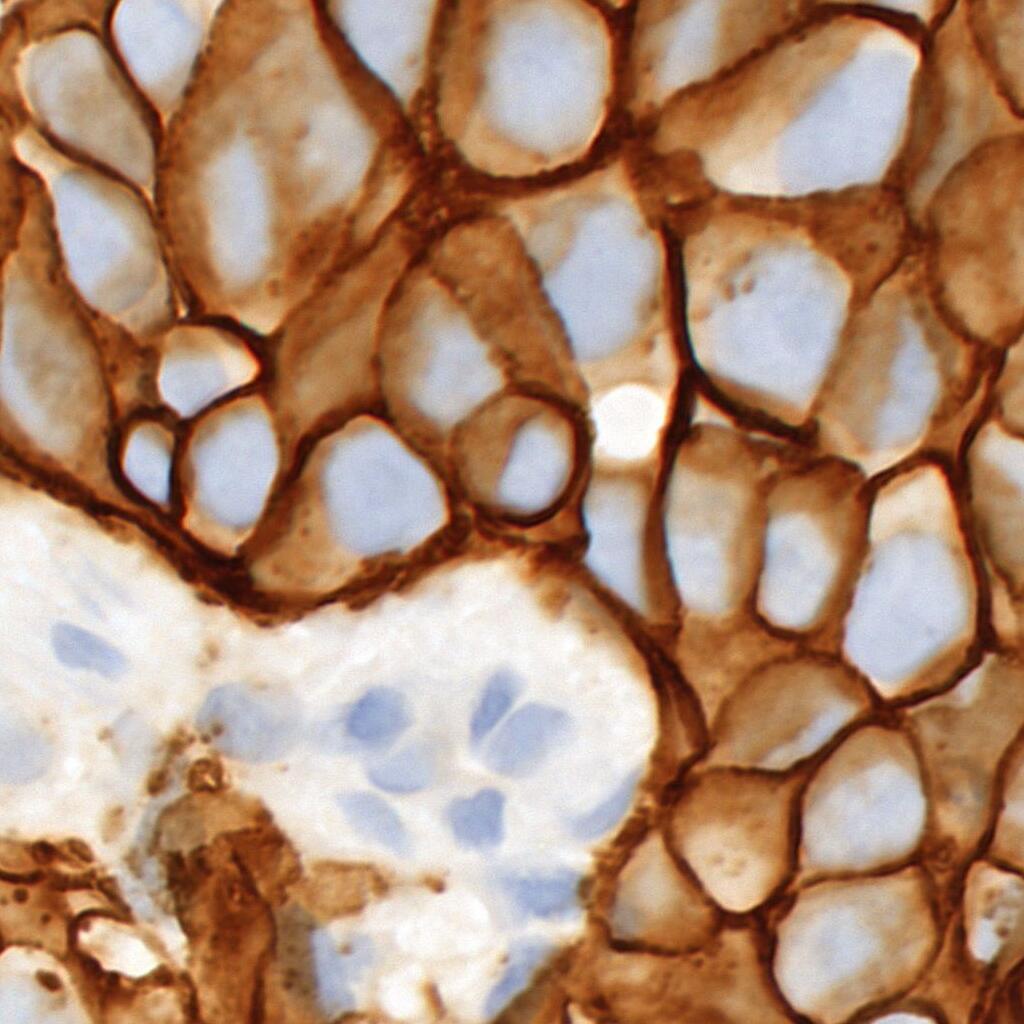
Breast carcinoma, HER2 immunostain.
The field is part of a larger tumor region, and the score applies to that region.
{"region_her2_ihc_score": "3+", "interpretation": "positive"}